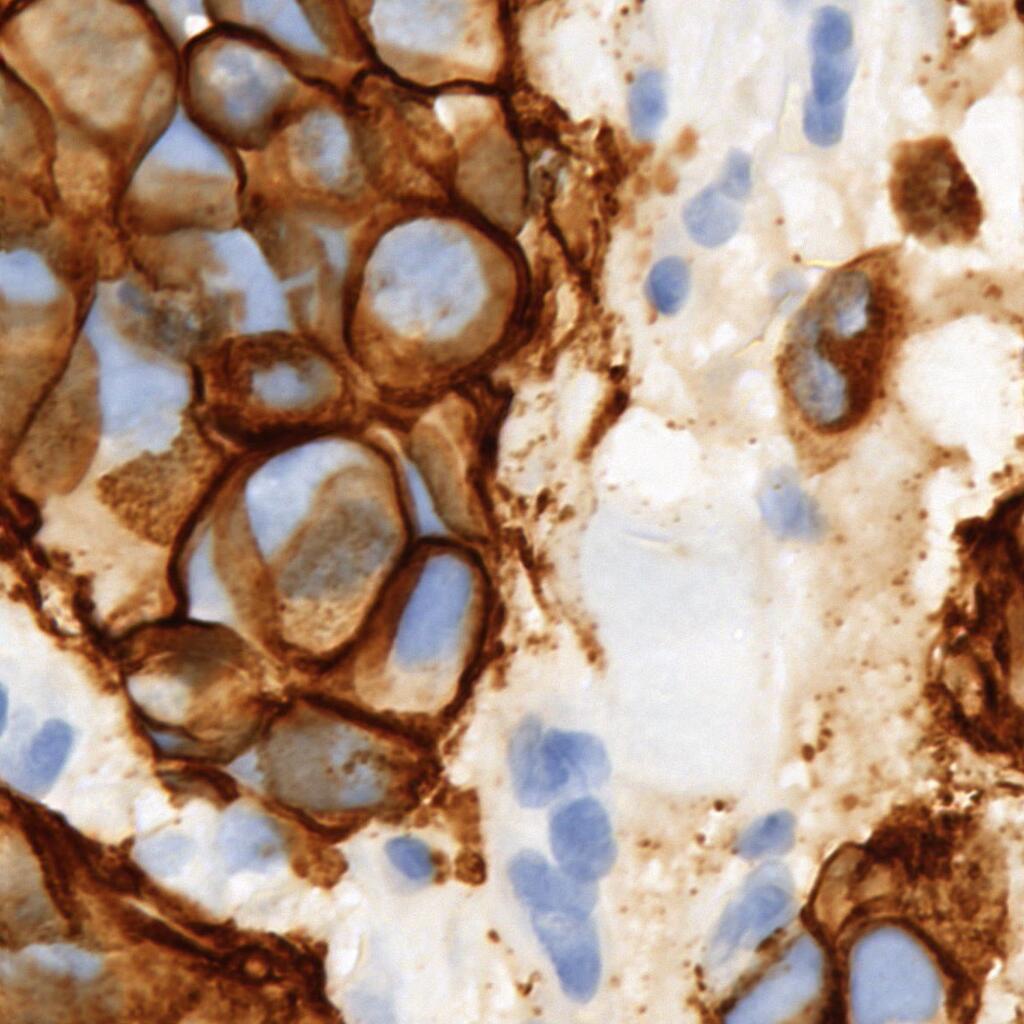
Breast carcinoma, HER2 immunostain.
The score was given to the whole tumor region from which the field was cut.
Region's HER2 IHC score: 3+
Interpretation: positive